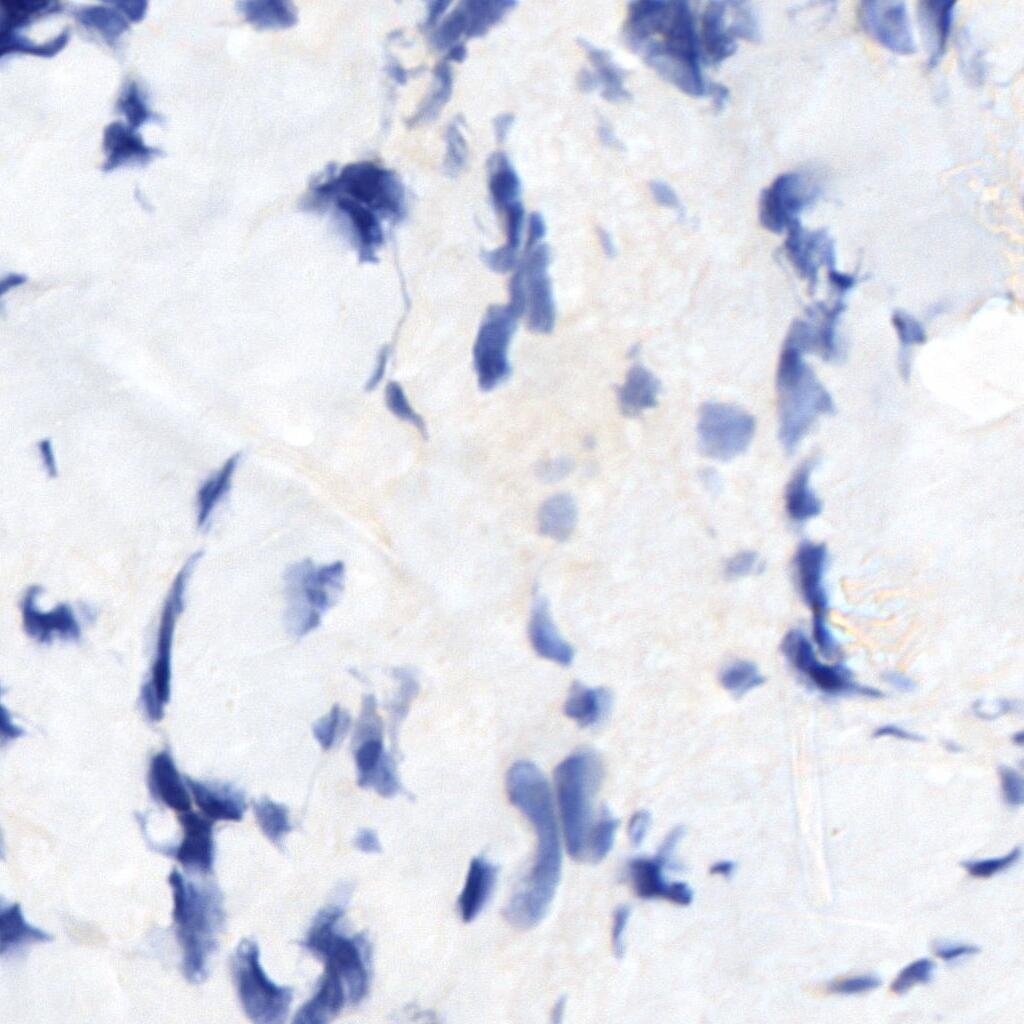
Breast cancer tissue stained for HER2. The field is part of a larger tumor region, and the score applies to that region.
The region is negative for HER2 by immunohistochemistry (score 0). One field does not decide a patient's score, which is read over all tumor cells in the specimen.